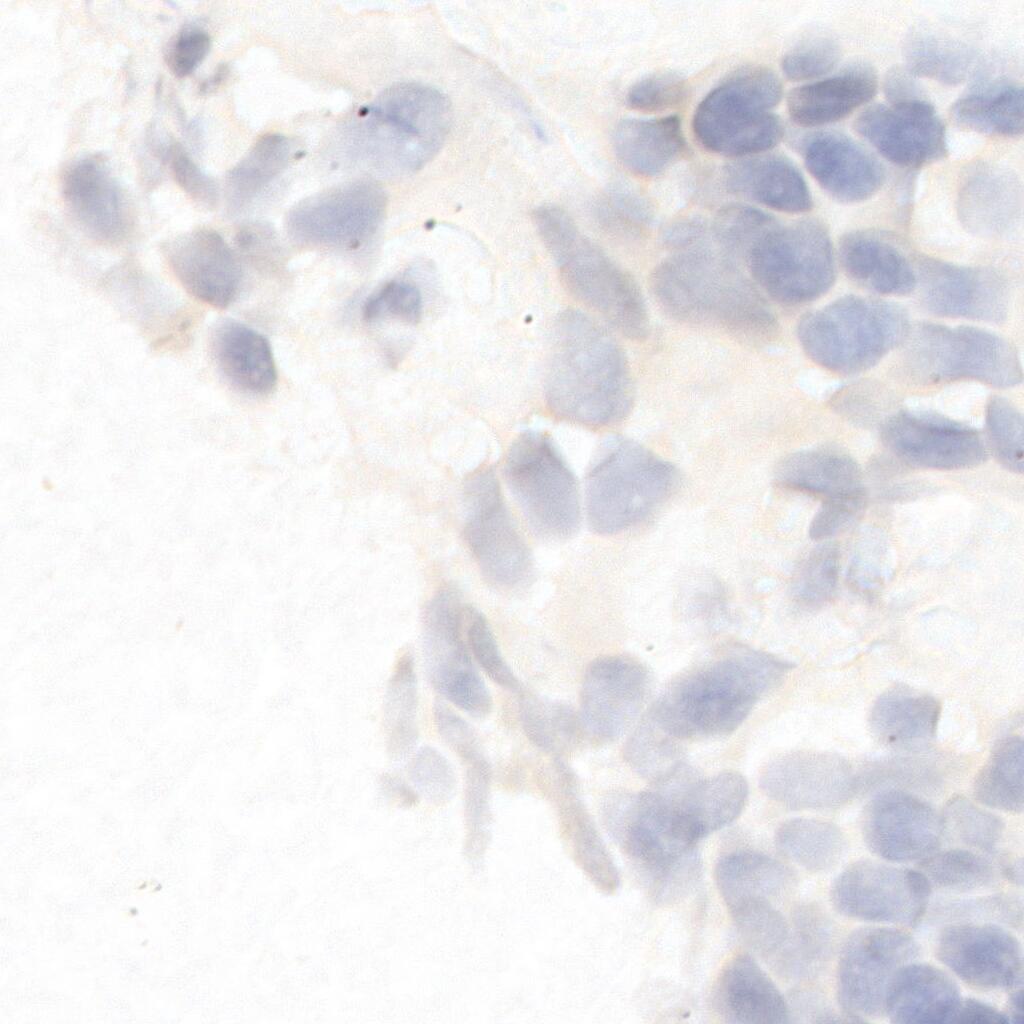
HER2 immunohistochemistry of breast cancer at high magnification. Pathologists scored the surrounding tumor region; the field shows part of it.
IHC score of the tumor region: 0
Interpretation: negative